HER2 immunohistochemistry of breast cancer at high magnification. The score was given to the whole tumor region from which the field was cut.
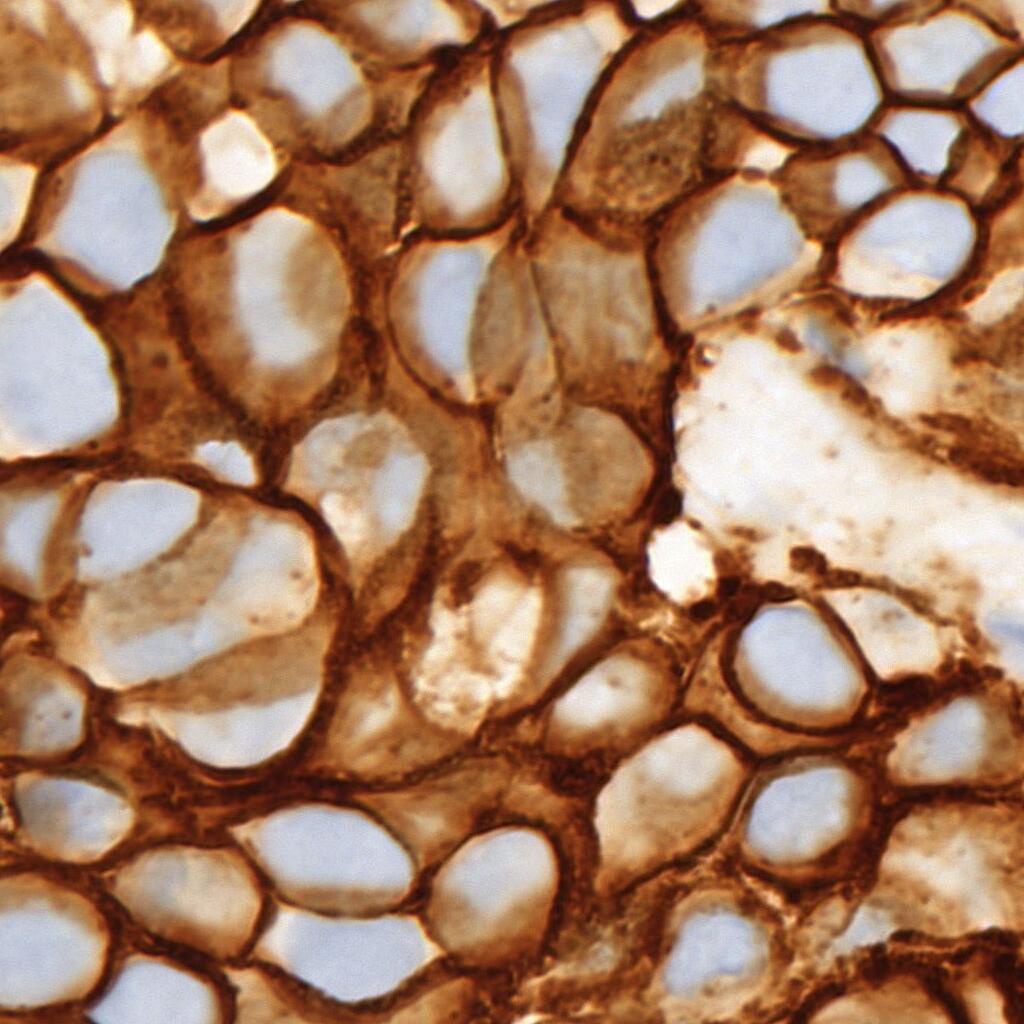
IHC score of the tumor region: 3+, positive.